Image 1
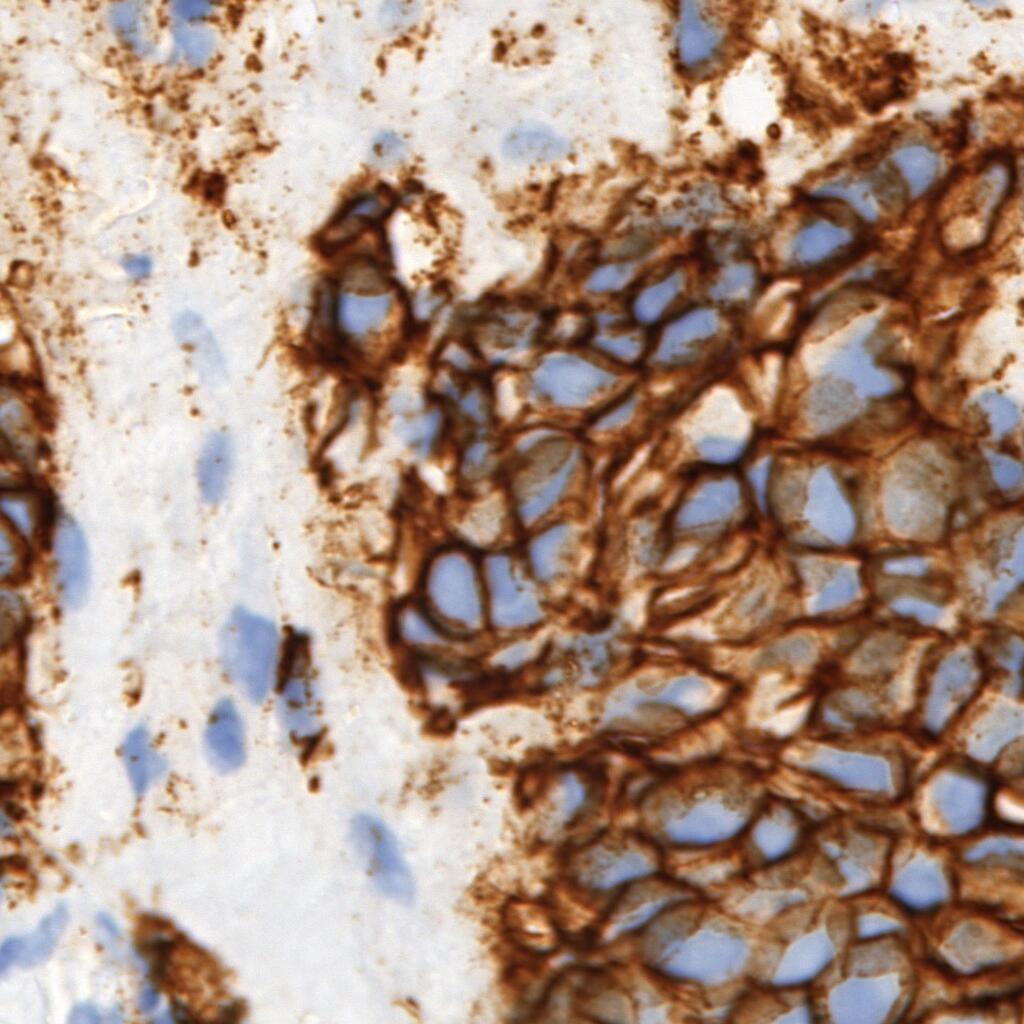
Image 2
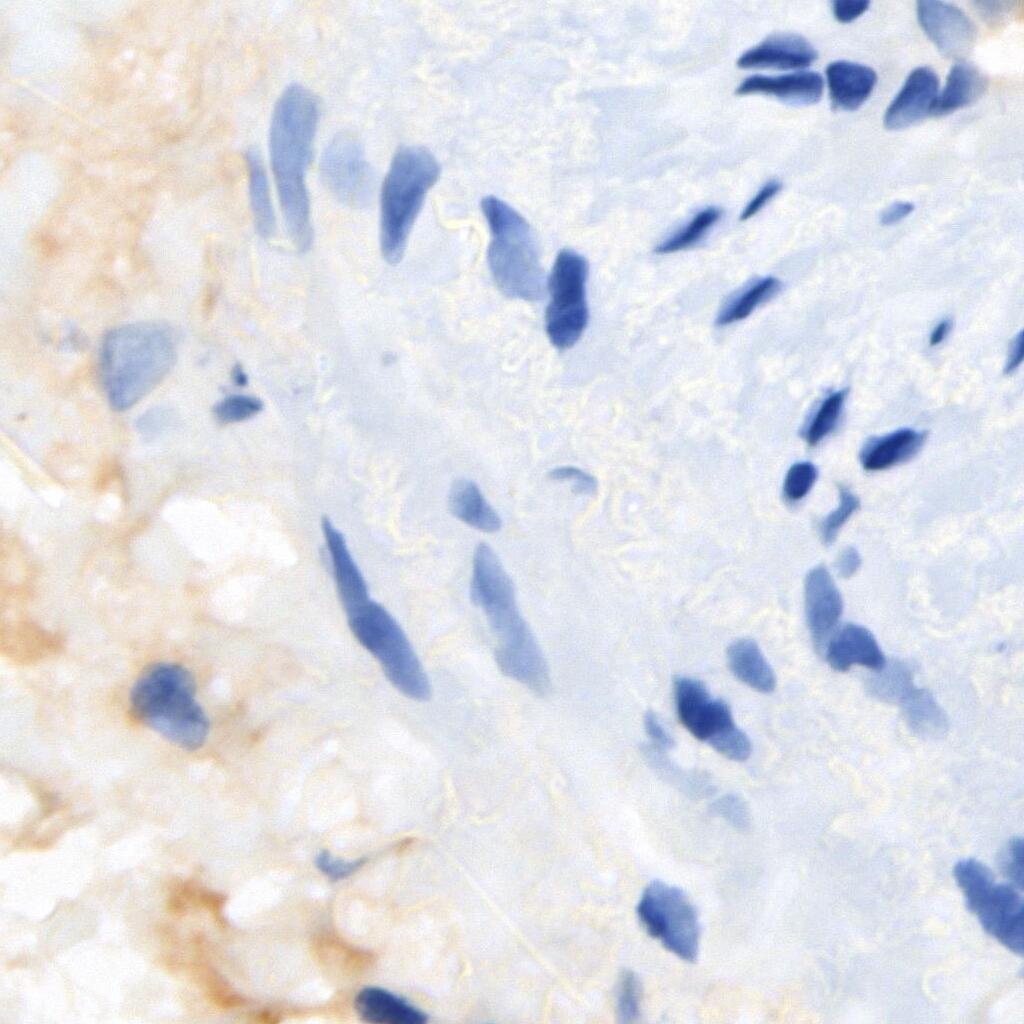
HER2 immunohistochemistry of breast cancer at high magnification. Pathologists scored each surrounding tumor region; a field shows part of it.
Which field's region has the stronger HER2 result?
The region of Image 1 (3+) scores higher than the region of Image 2 (0).
Image 1: positive.
Image 2: negative.